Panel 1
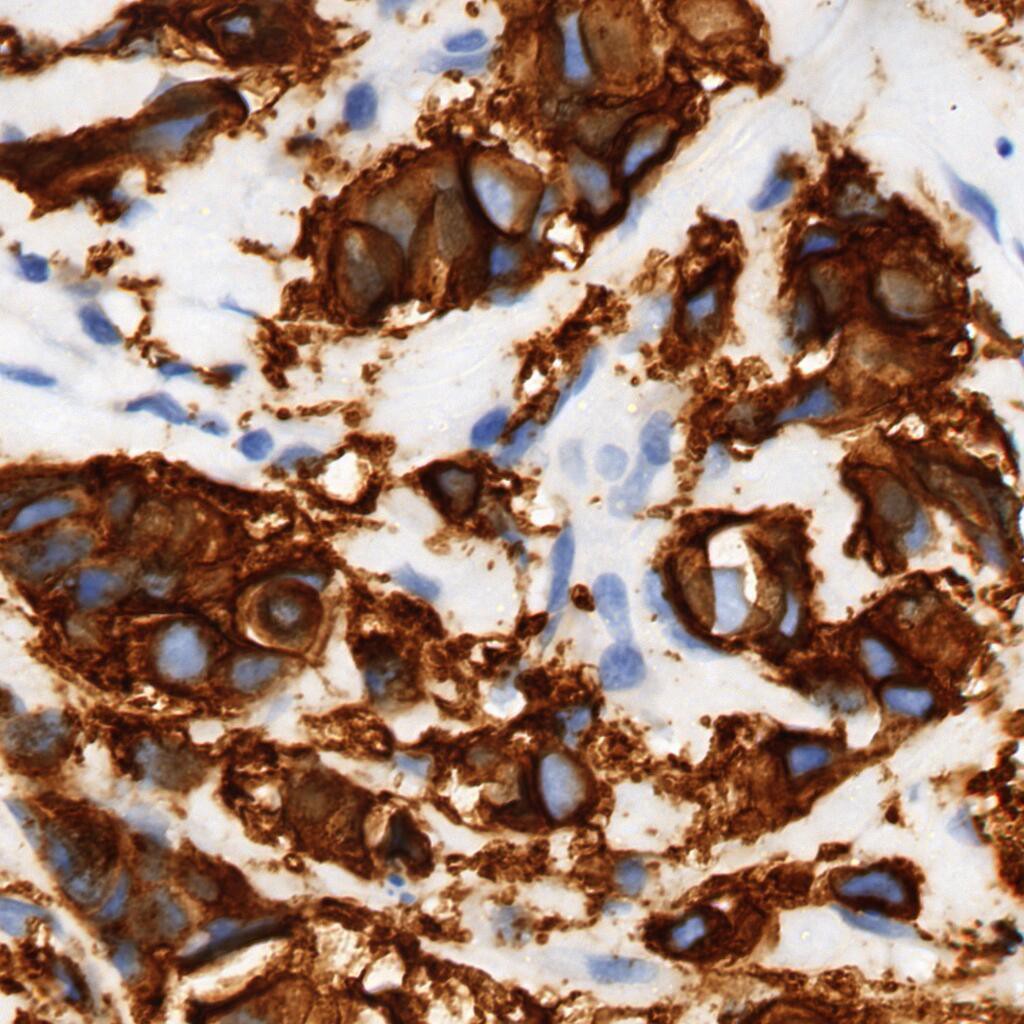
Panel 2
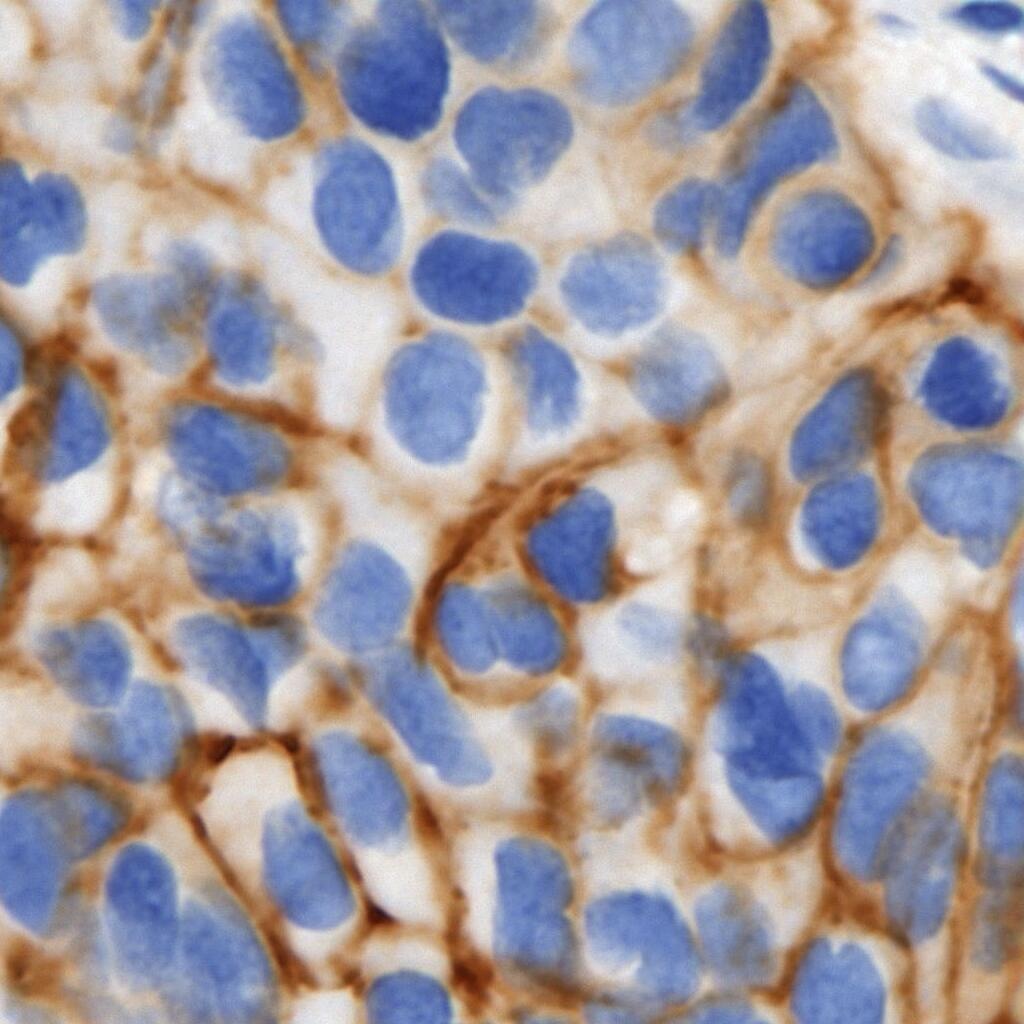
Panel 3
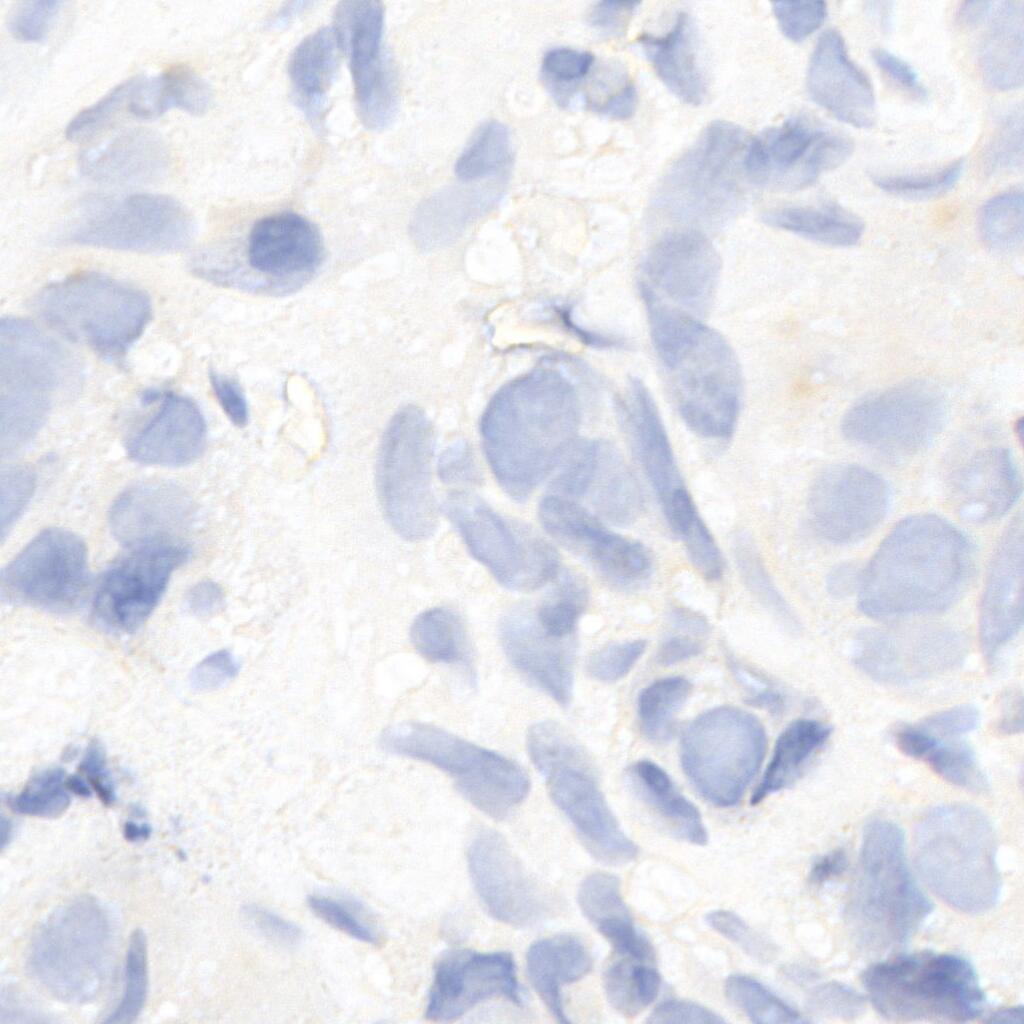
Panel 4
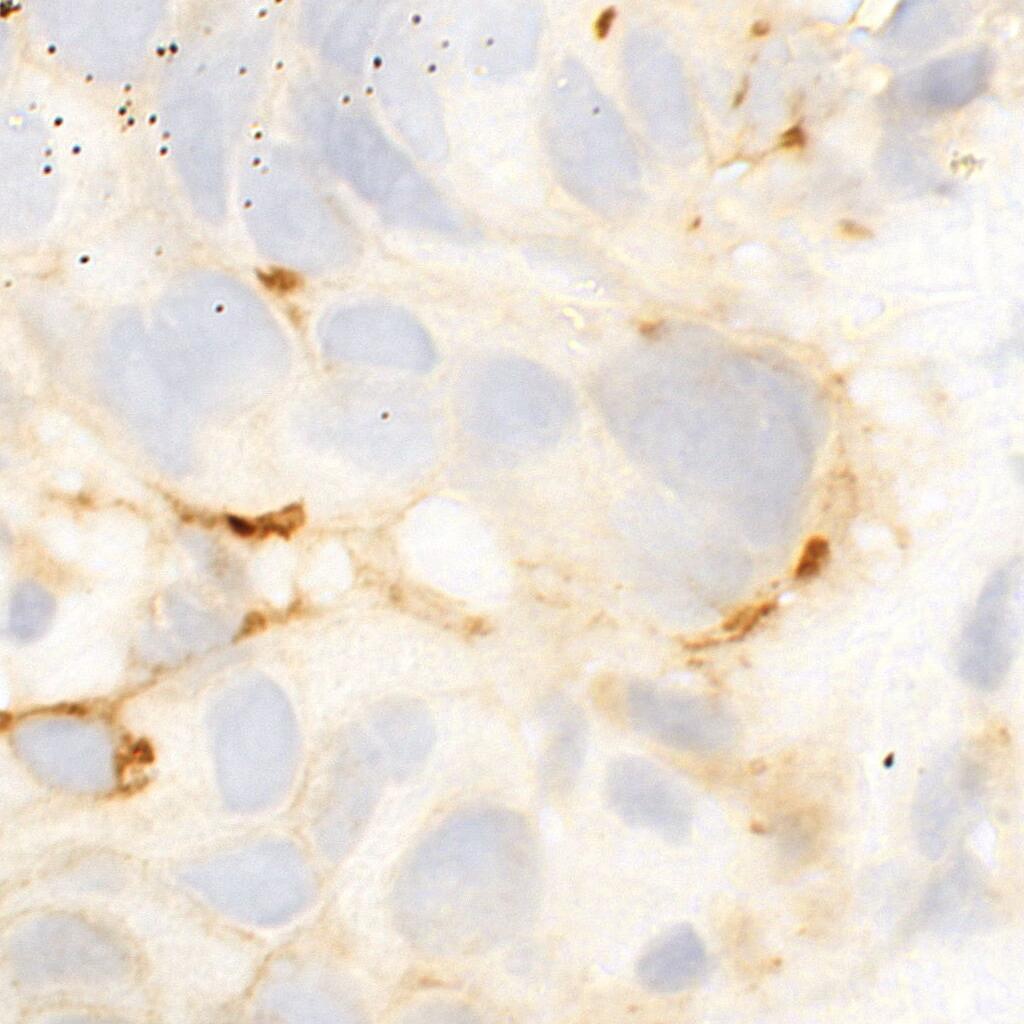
Breast cancer tissue stained for HER2.
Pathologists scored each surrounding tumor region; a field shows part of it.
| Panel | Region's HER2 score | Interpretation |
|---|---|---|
| 1 | 3+ | positive |
| 2 | 2+ | equivocal |
| 3 | 0 | negative |
| 4 | 1+ | negative |